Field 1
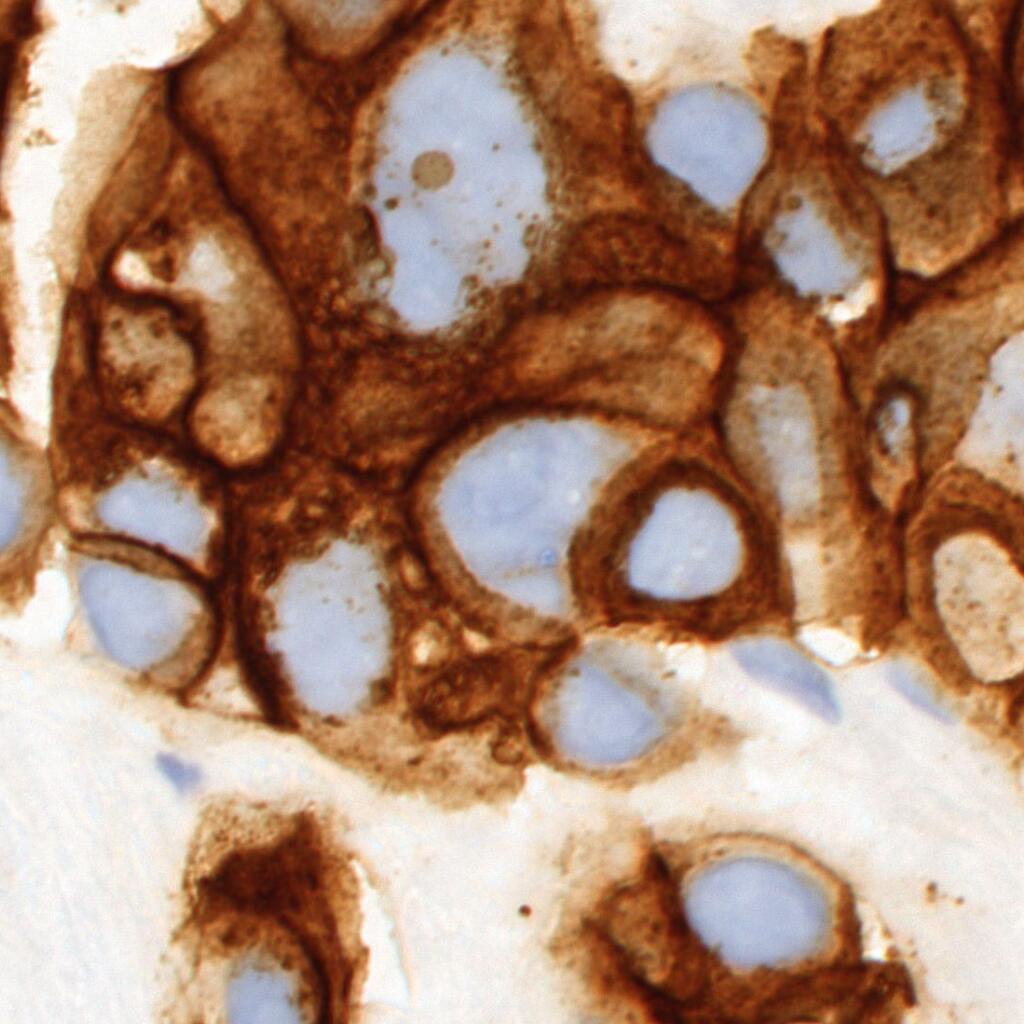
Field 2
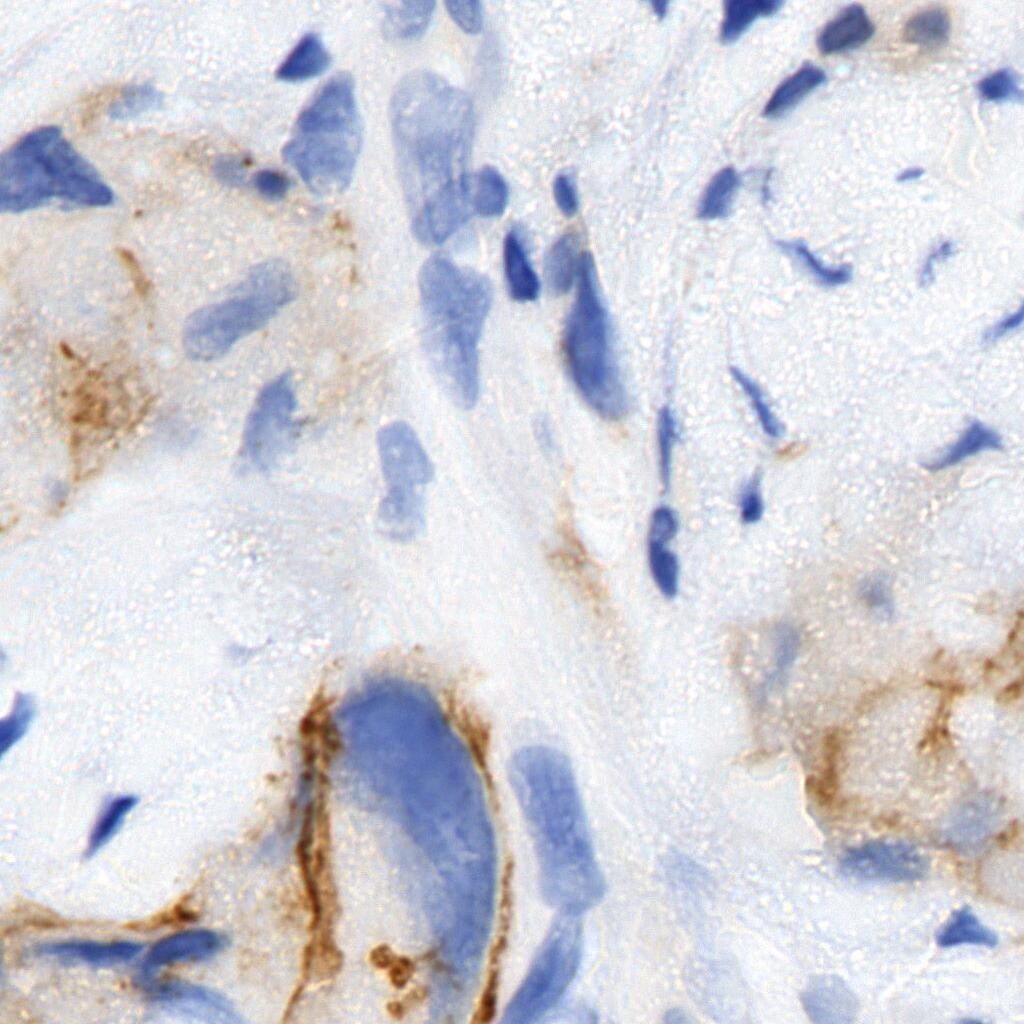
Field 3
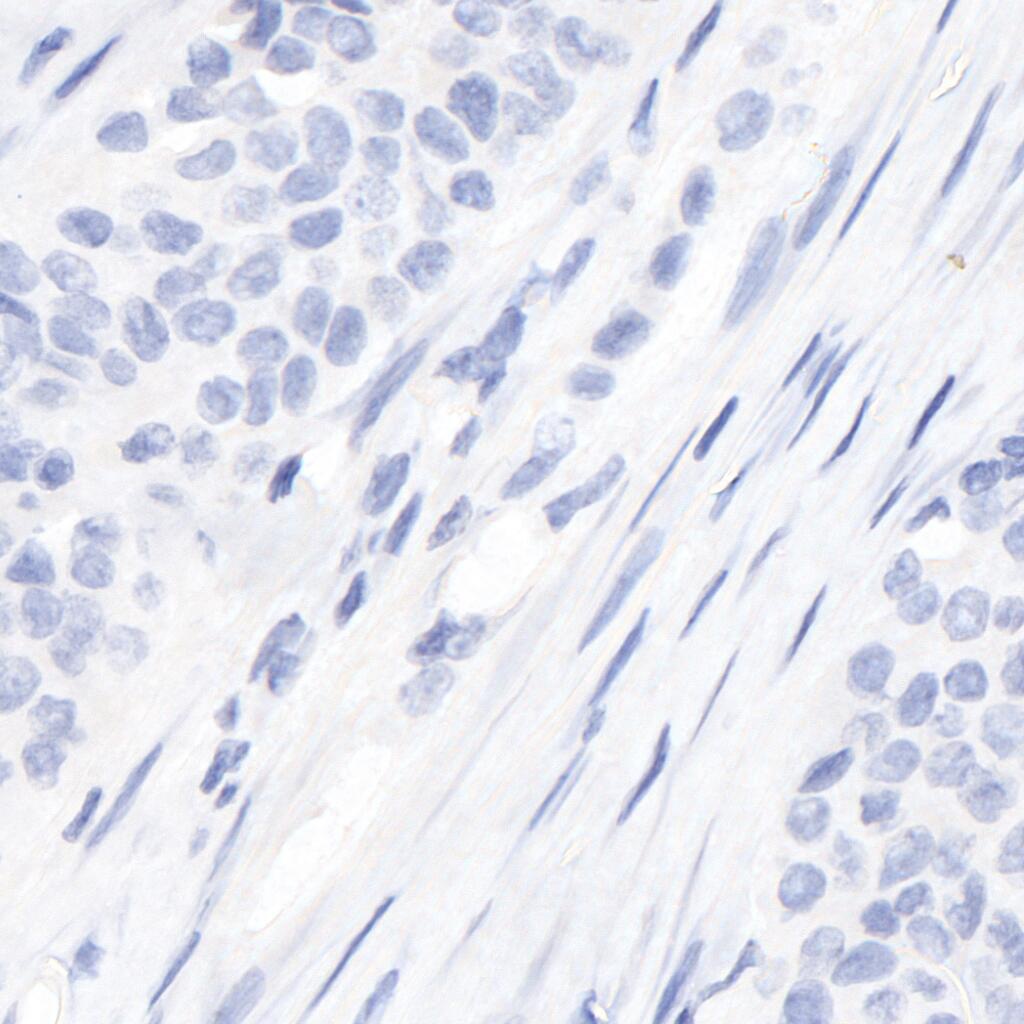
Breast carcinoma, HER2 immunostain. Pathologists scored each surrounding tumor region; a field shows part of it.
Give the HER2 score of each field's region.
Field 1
The region scores 3+, a score defined as strong, complete circumferential membrane staining in more than 10% of tumor cells. The result is positive.
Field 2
HER2 score of the region: 2+ (equivocal).
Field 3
The region is negative for HER2 by immunohistochemistry (score 0).